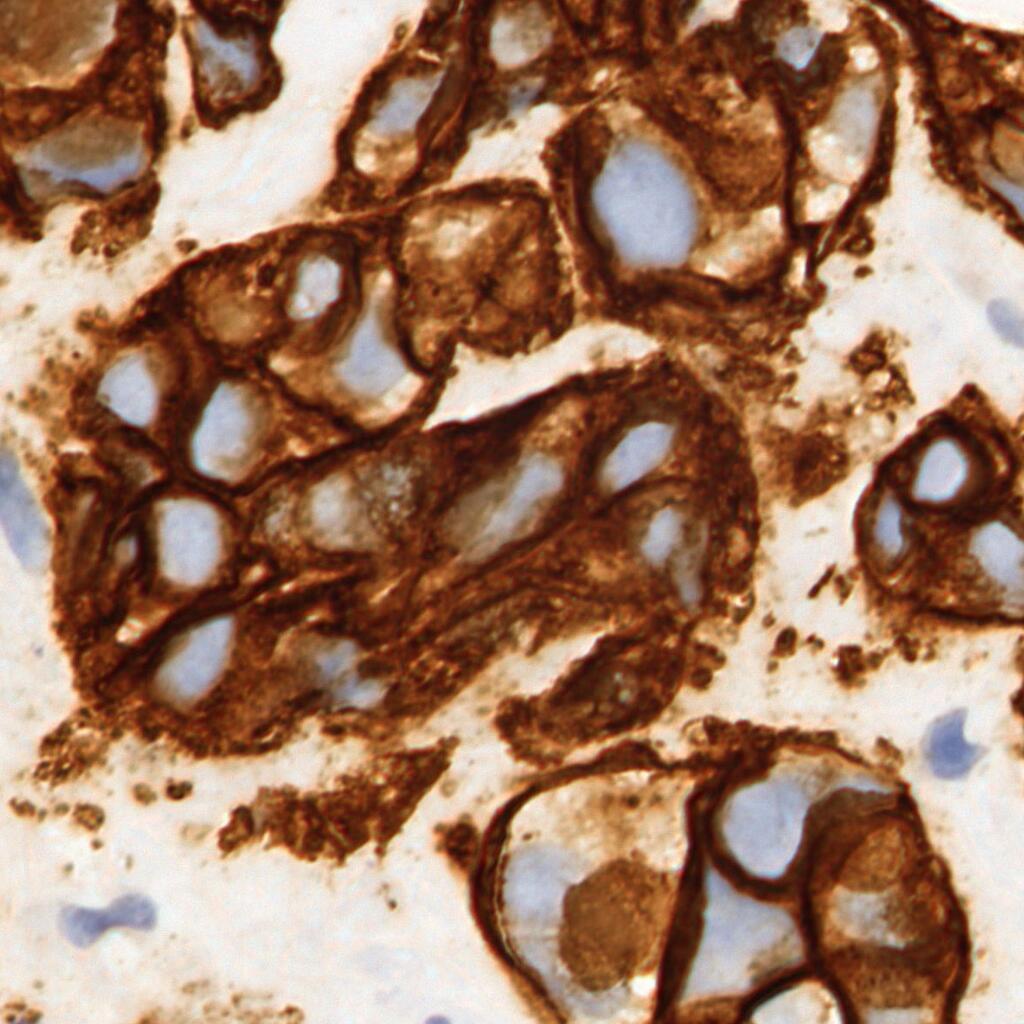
HER2 immunohistochemistry of breast cancer at high magnification.
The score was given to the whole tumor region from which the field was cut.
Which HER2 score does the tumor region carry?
IHC score of the tumor region: 3+, positive. This score means strong, complete circumferential membrane staining in more than 10% of tumor cells. A patient's HER2 score is read over the whole tumor, not one field.